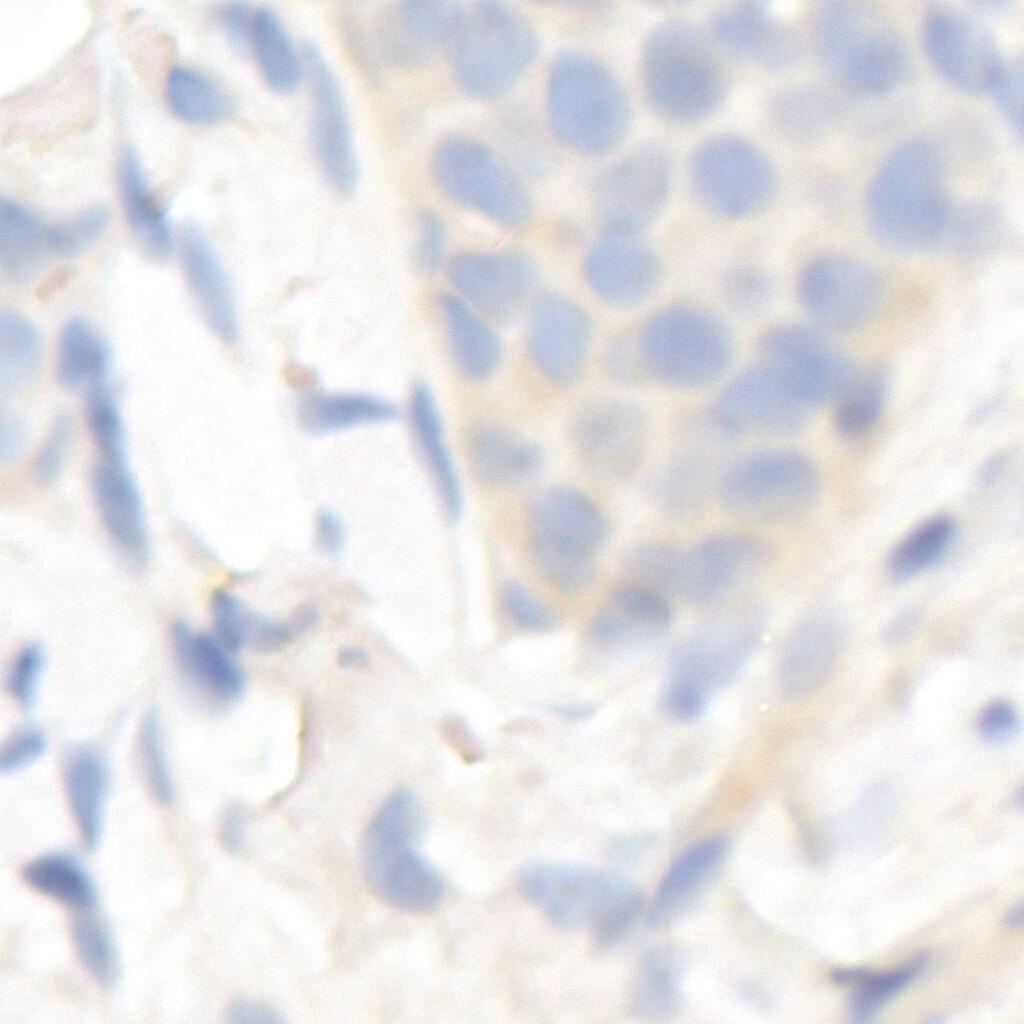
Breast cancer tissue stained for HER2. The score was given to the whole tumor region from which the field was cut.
The region scores 0, which is negative.